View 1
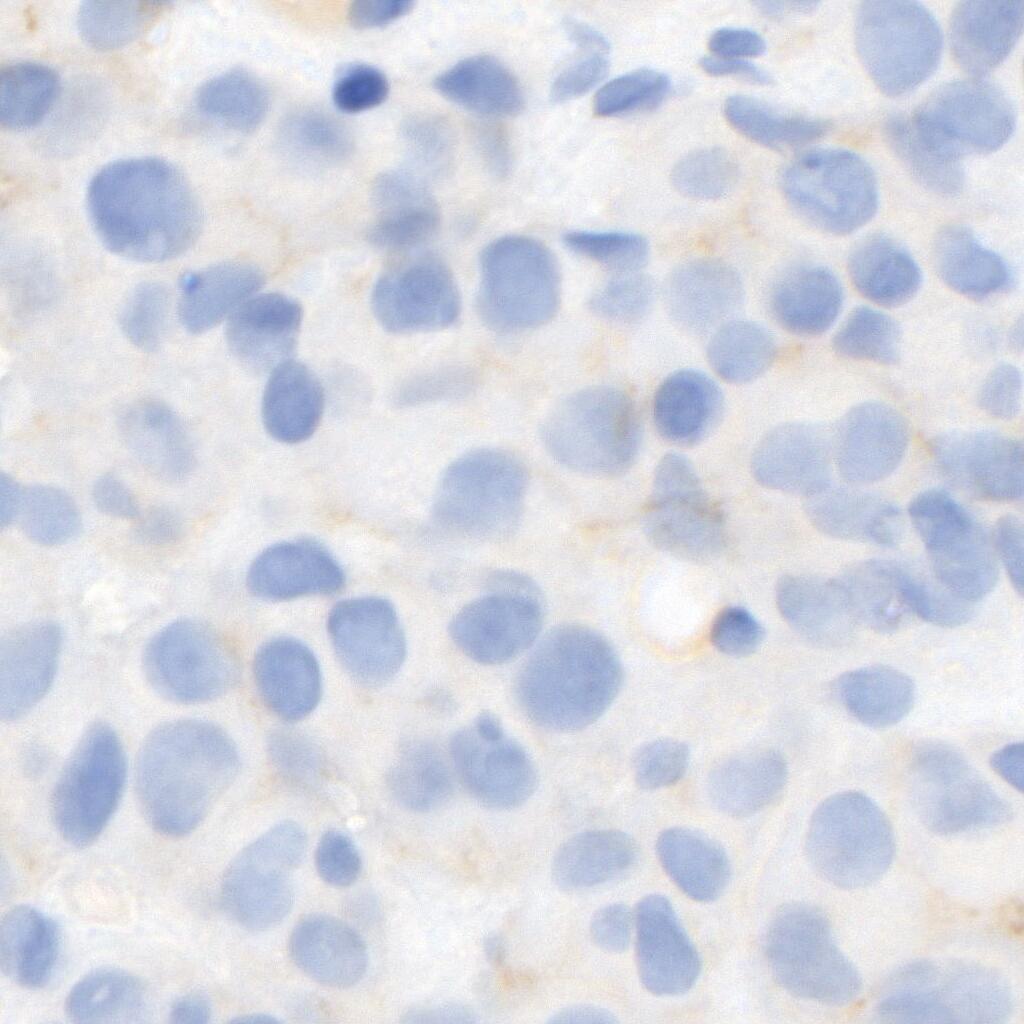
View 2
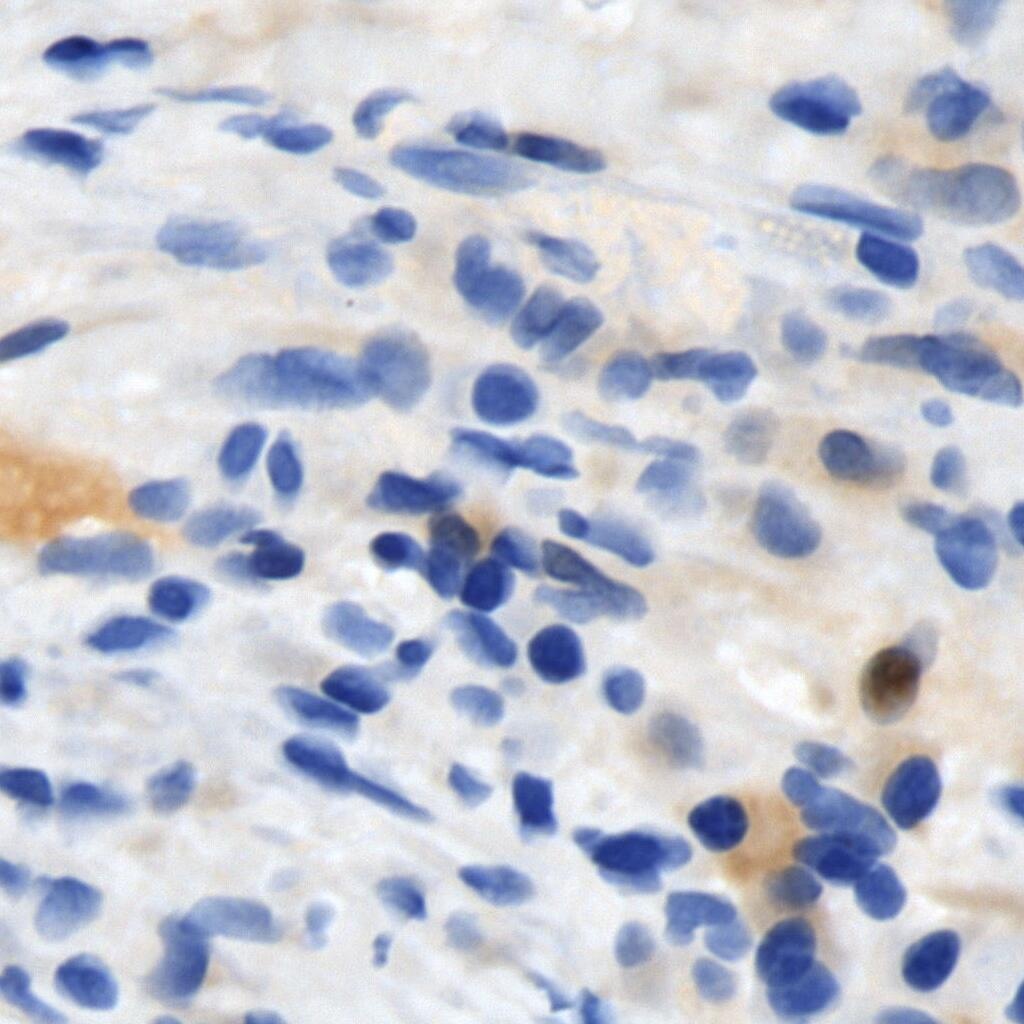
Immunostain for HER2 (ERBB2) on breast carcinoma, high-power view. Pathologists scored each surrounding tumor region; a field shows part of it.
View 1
Region's HER2 IHC score: 0, negative.
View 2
HER2 score of the region: 0, negative.